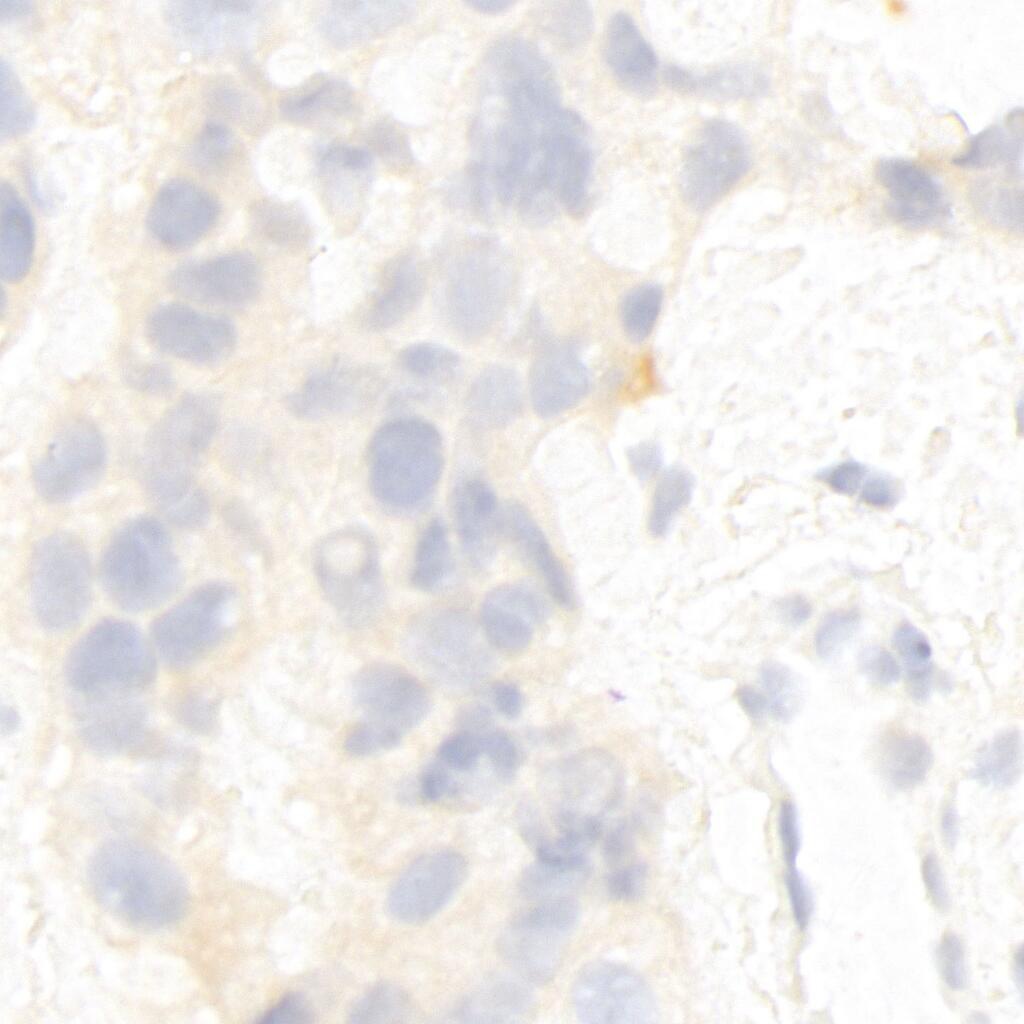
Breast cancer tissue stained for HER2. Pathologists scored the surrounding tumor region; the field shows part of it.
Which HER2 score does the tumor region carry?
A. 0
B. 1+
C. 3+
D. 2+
A. 0